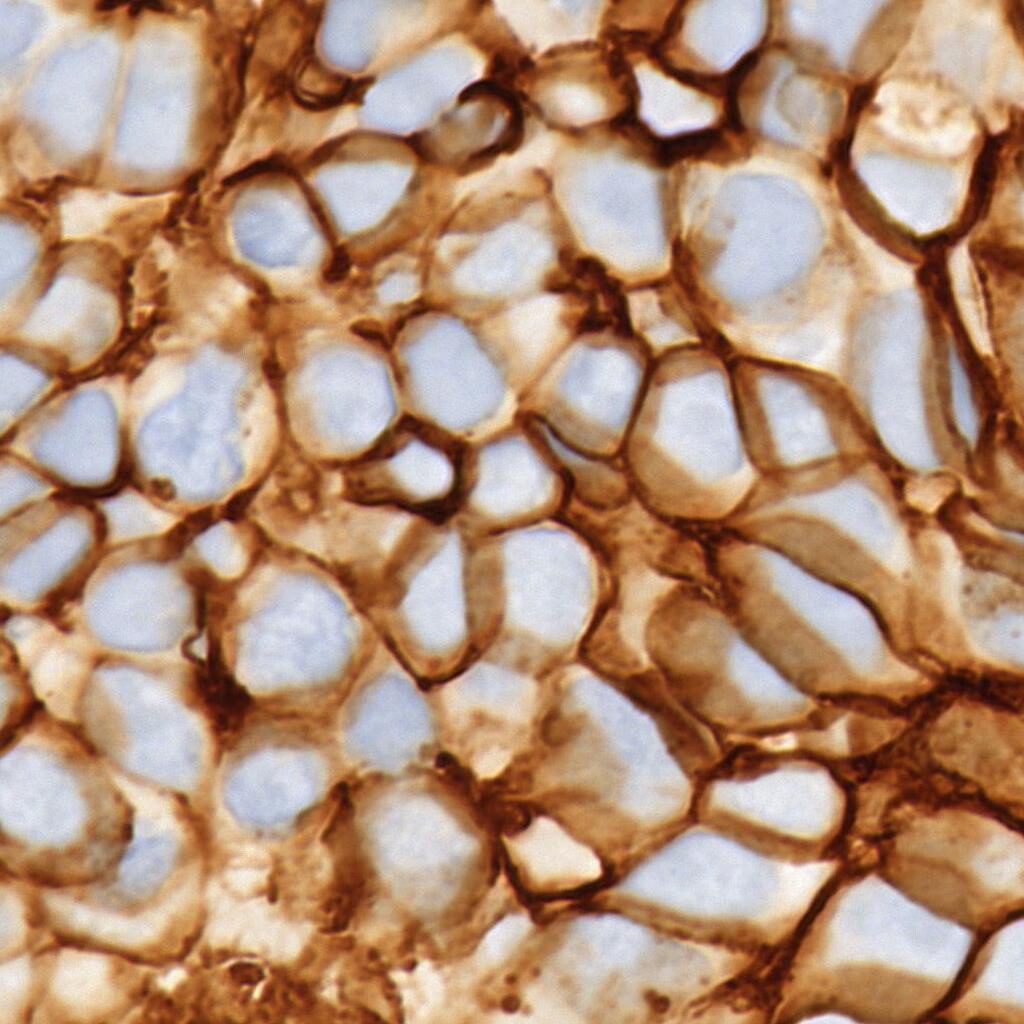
Immunostain for HER2 (ERBB2) on breast carcinoma, high-power view.
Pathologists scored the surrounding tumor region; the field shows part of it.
Region's HER2 IHC score: 3+, positive.